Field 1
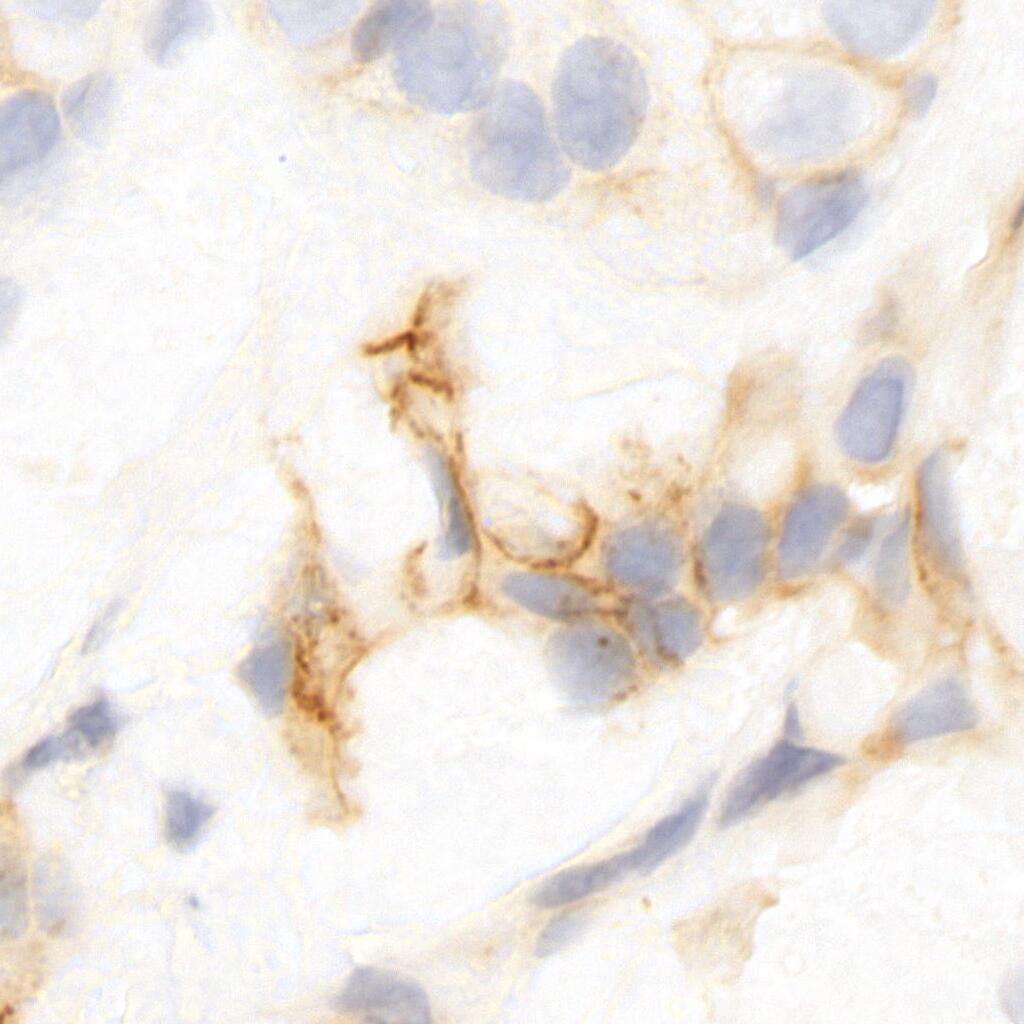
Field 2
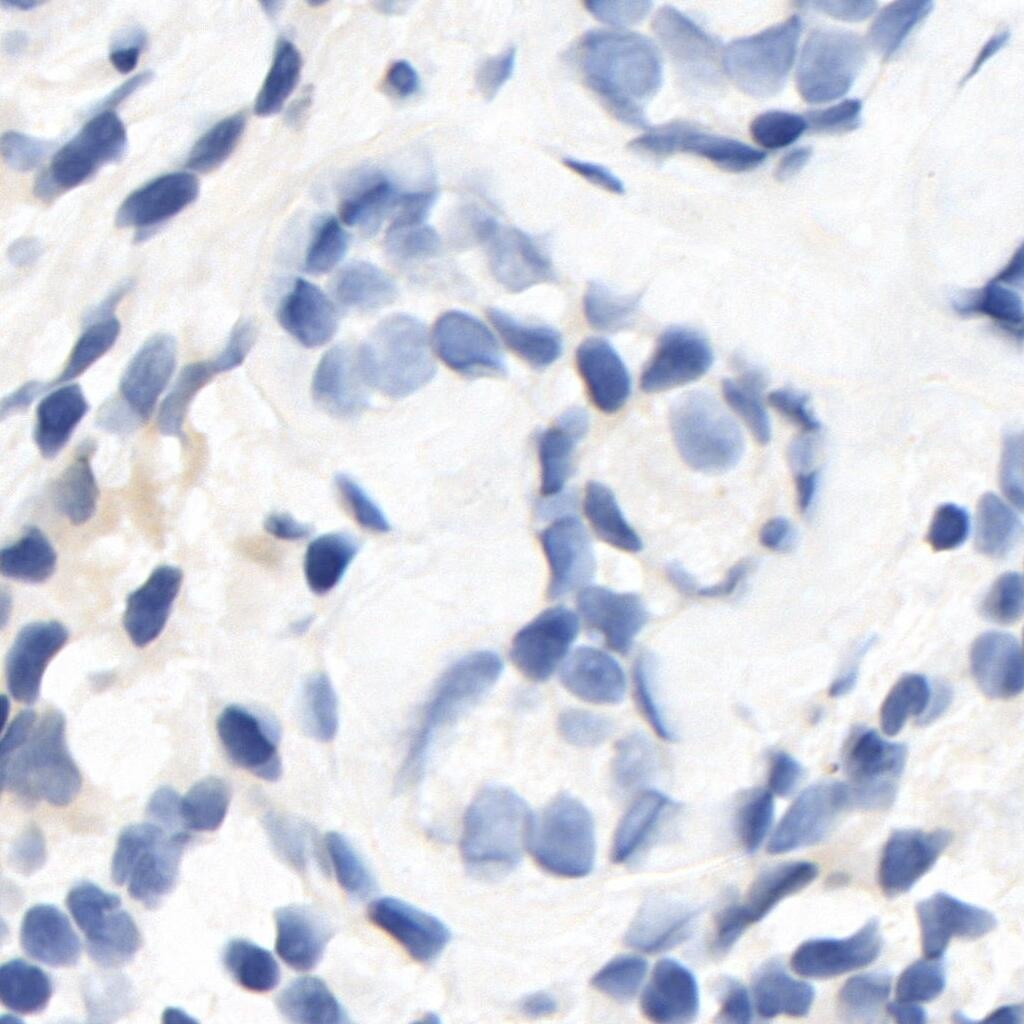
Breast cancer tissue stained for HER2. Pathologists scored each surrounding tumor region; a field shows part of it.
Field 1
The region scores 1+, which is negative. One field does not decide a patient's score, which is read over all tumor cells in the specimen.
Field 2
The region is negative for HER2 by immunohistochemistry (score 0).